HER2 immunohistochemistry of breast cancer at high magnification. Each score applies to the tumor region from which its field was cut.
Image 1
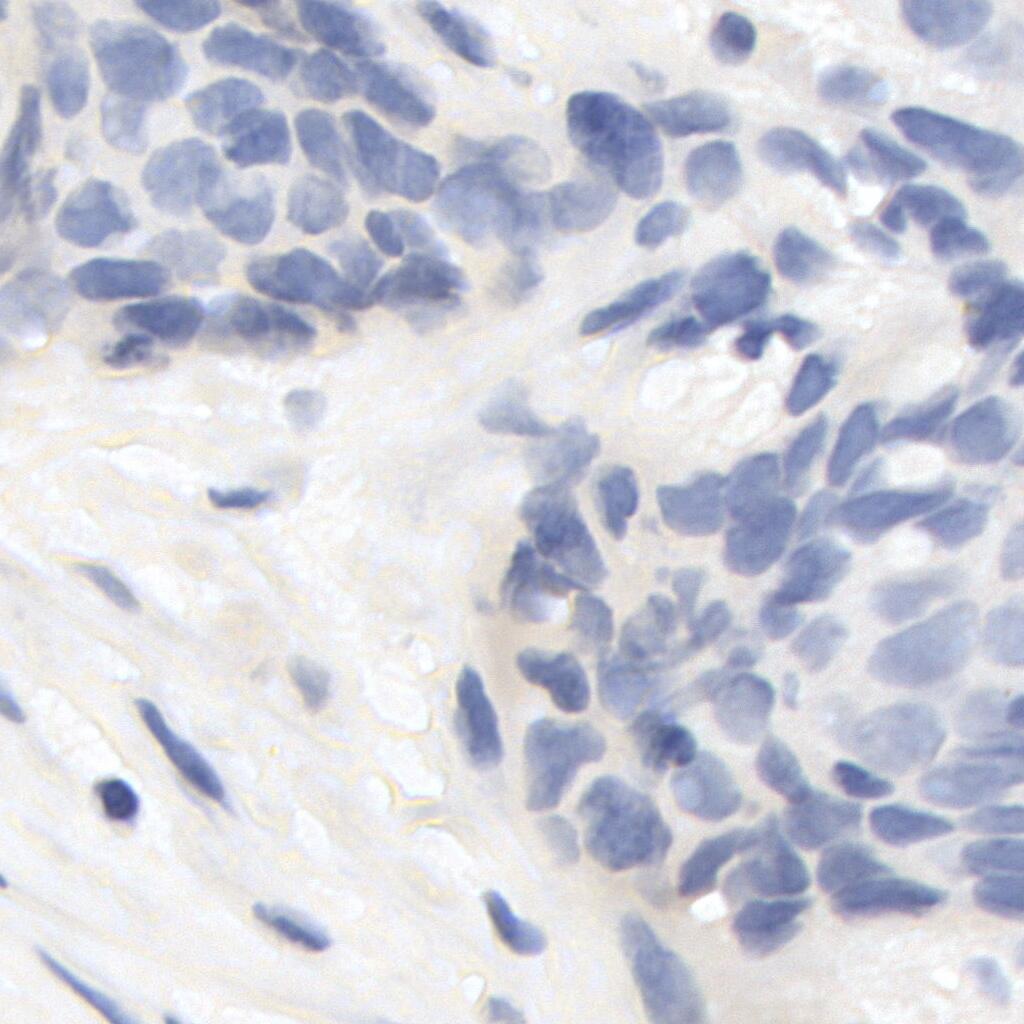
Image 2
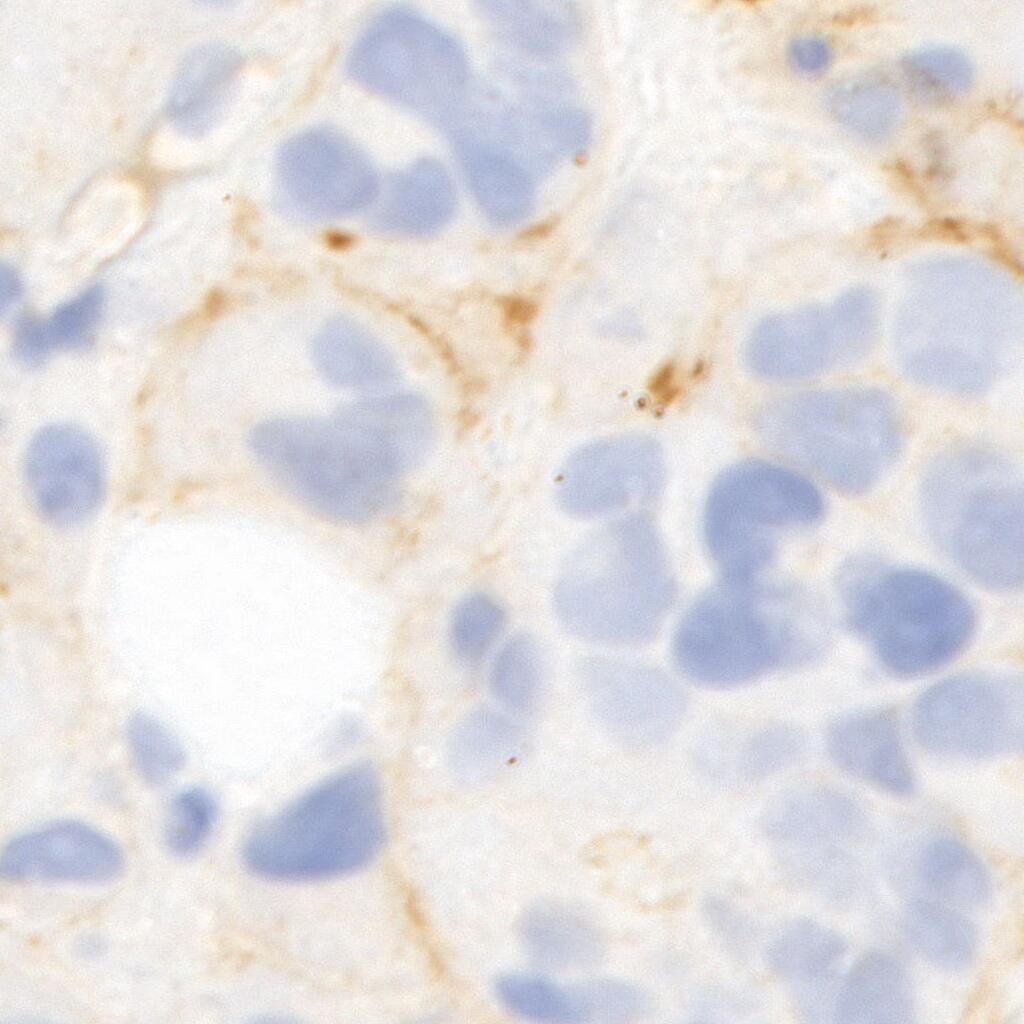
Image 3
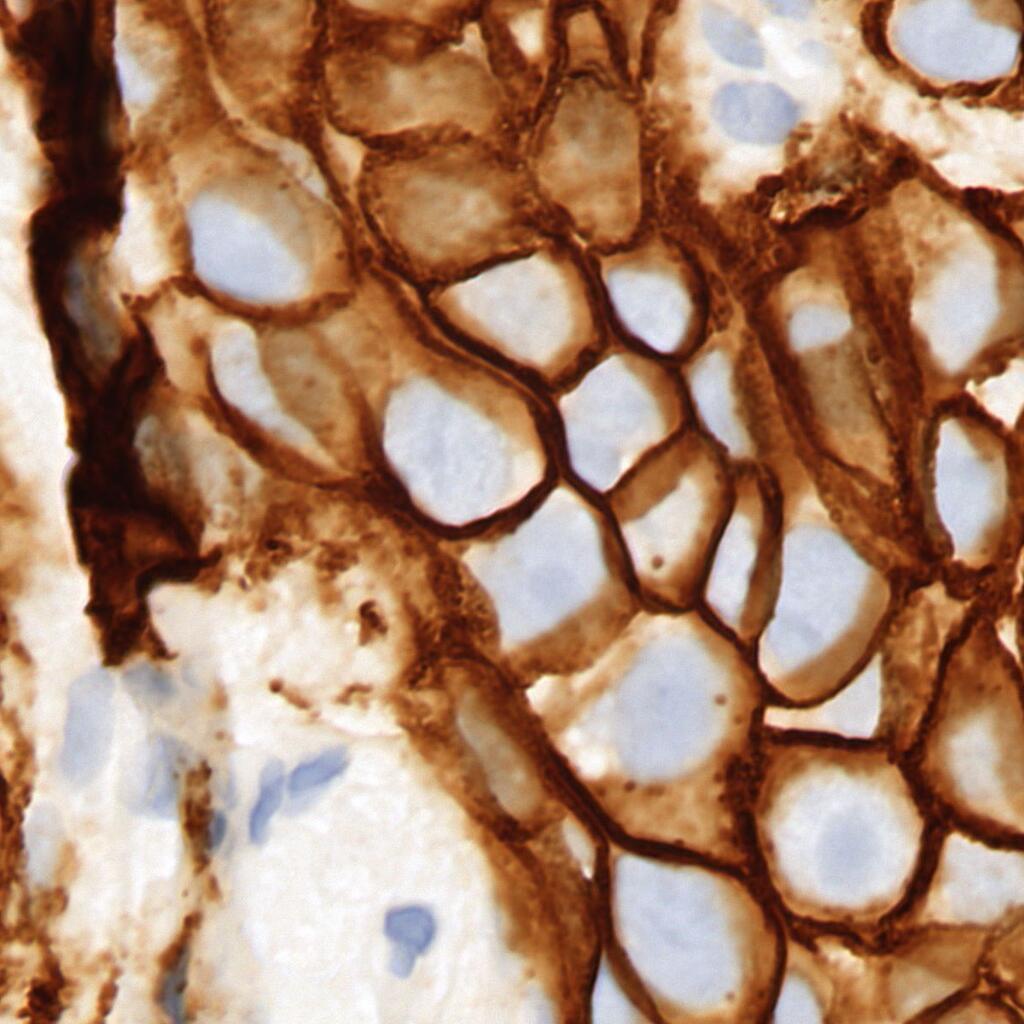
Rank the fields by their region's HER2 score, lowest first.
Image 1 (0), Image 2 (1+), Image 3 (3+).
Image 1: negative.
Image 2: negative.
Image 3: positive.